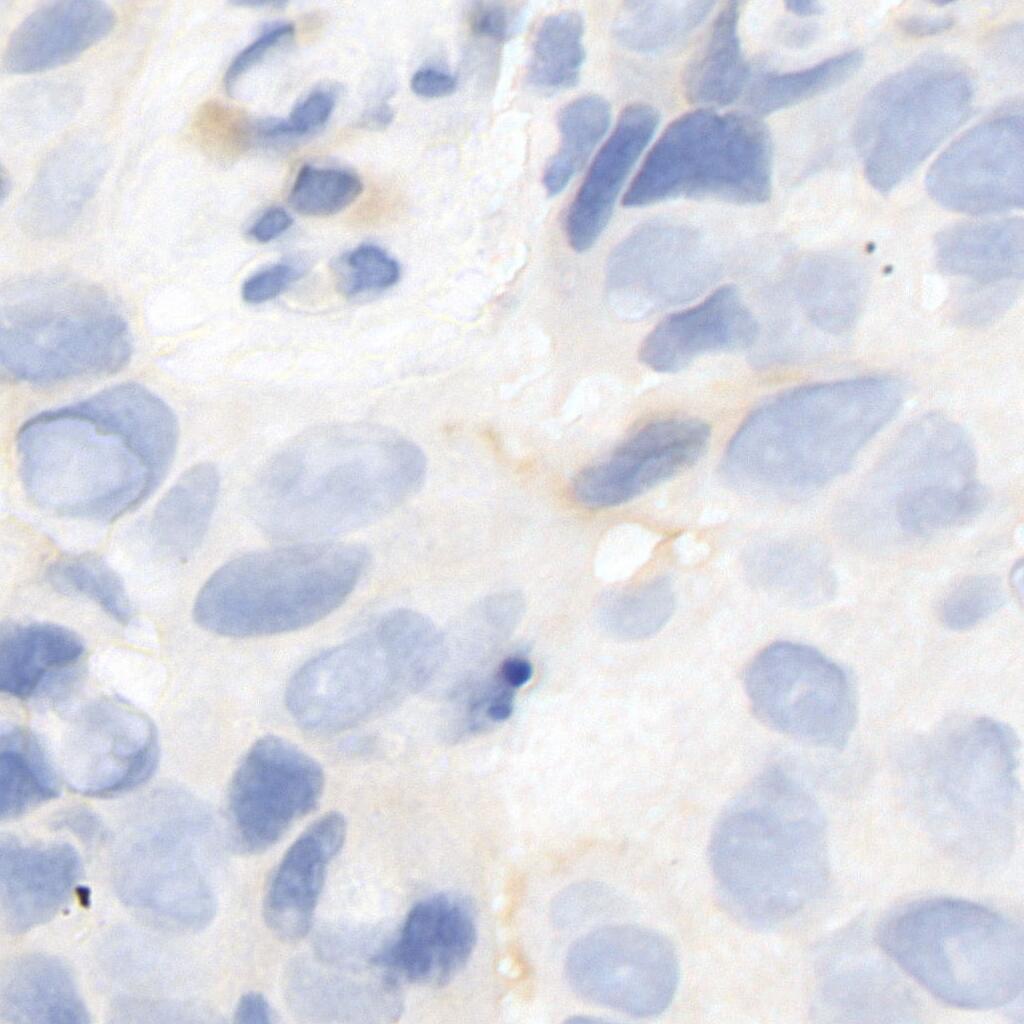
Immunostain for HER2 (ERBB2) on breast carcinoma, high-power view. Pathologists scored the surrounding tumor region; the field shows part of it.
The region scores 0, which is negative.